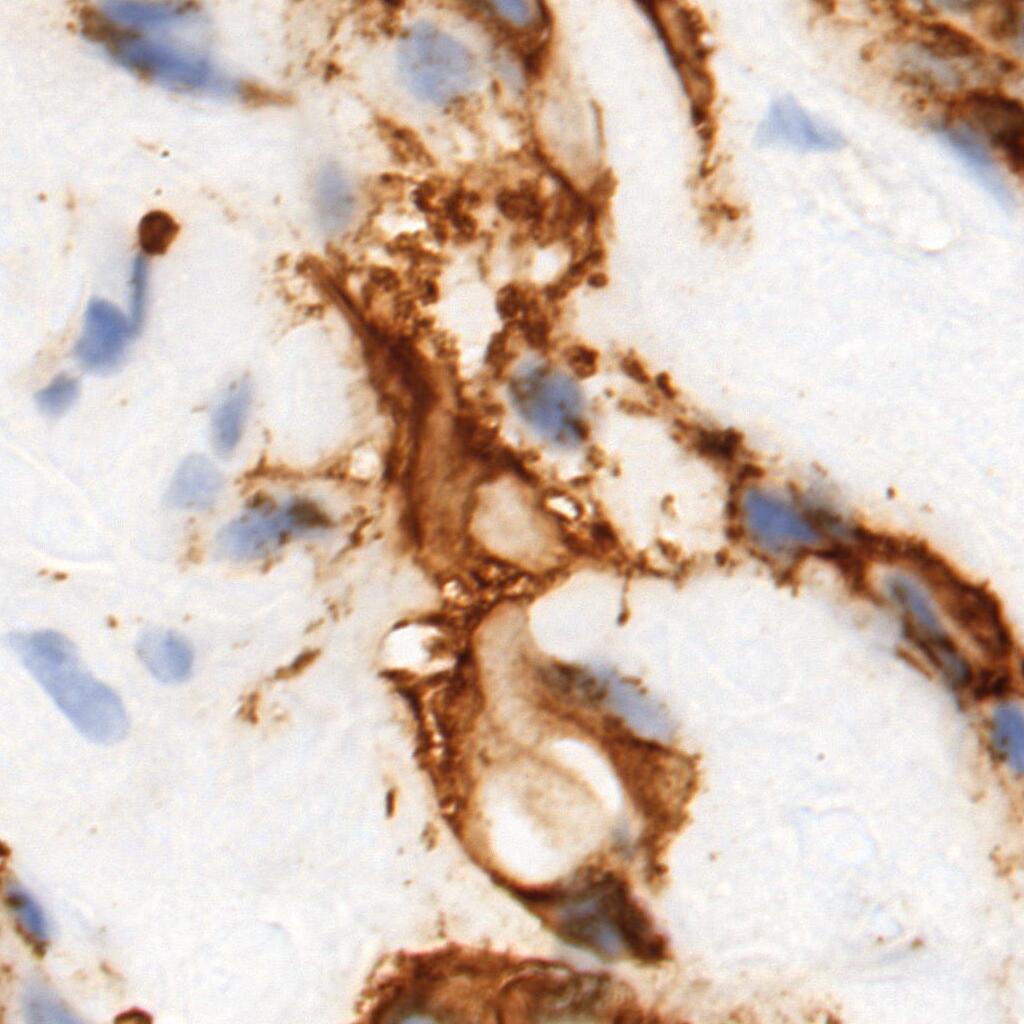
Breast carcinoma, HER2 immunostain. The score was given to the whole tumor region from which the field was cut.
Region's HER2 IHC score: 3+
Interpretation: positive